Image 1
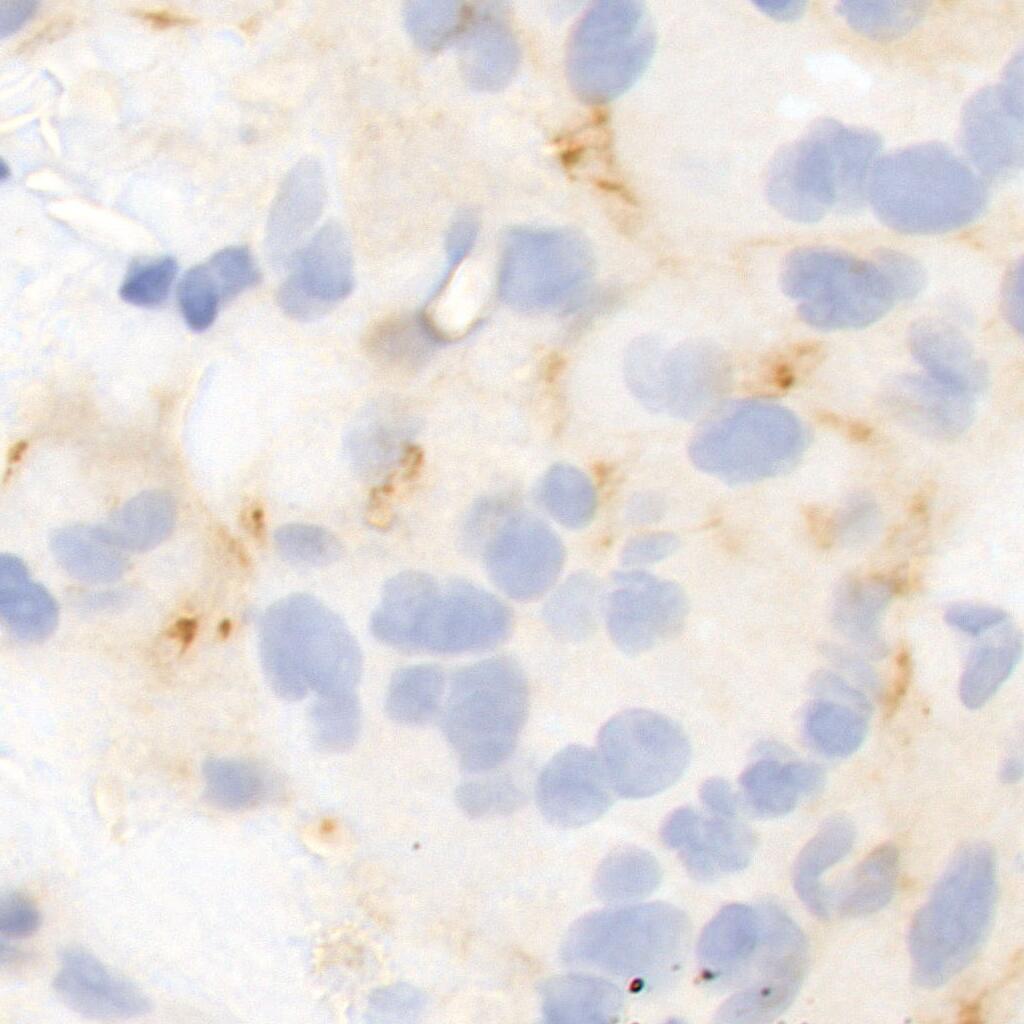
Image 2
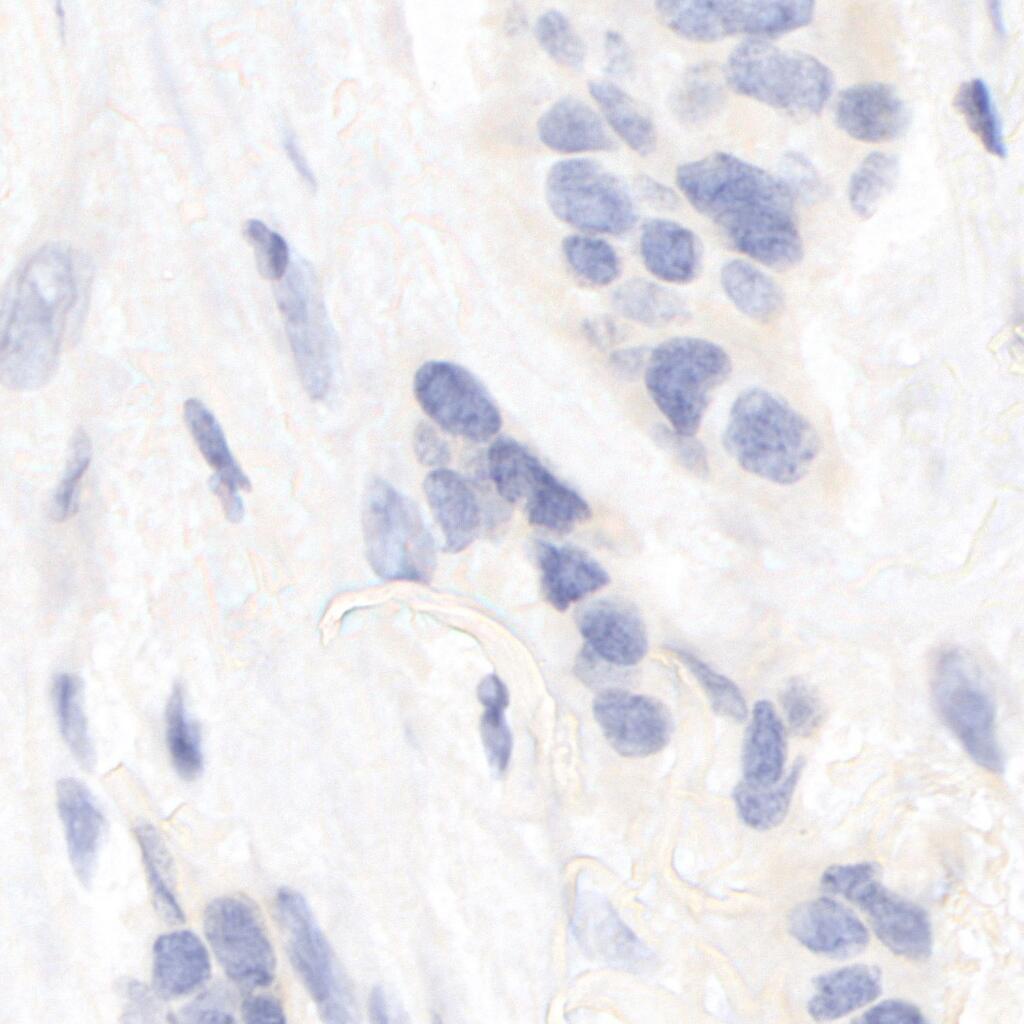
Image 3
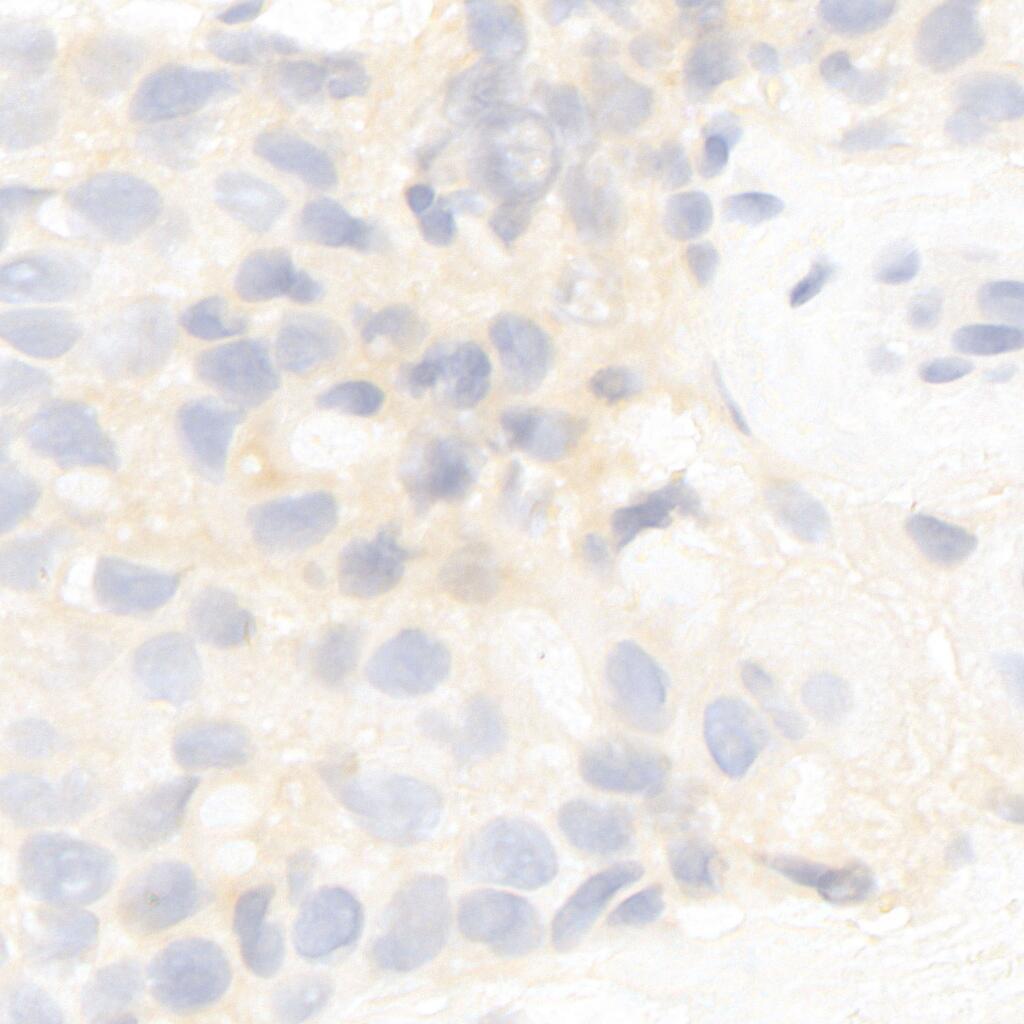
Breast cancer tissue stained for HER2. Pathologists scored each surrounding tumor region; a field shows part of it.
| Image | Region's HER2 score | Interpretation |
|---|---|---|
| 1 | 1+ | negative |
| 2 | 0 | negative |
| 3 | 0 | negative |